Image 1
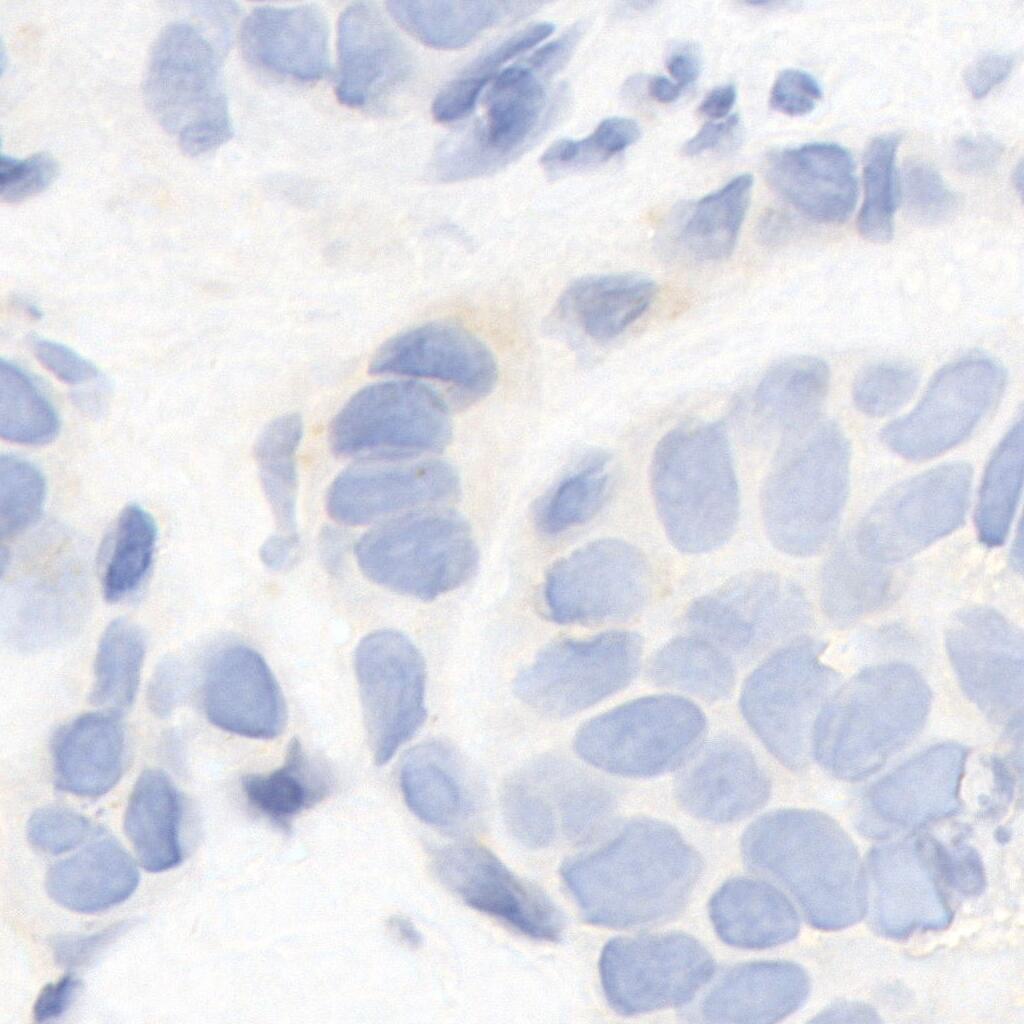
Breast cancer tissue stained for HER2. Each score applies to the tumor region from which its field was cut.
HER2 score of the region: 0 (negative).
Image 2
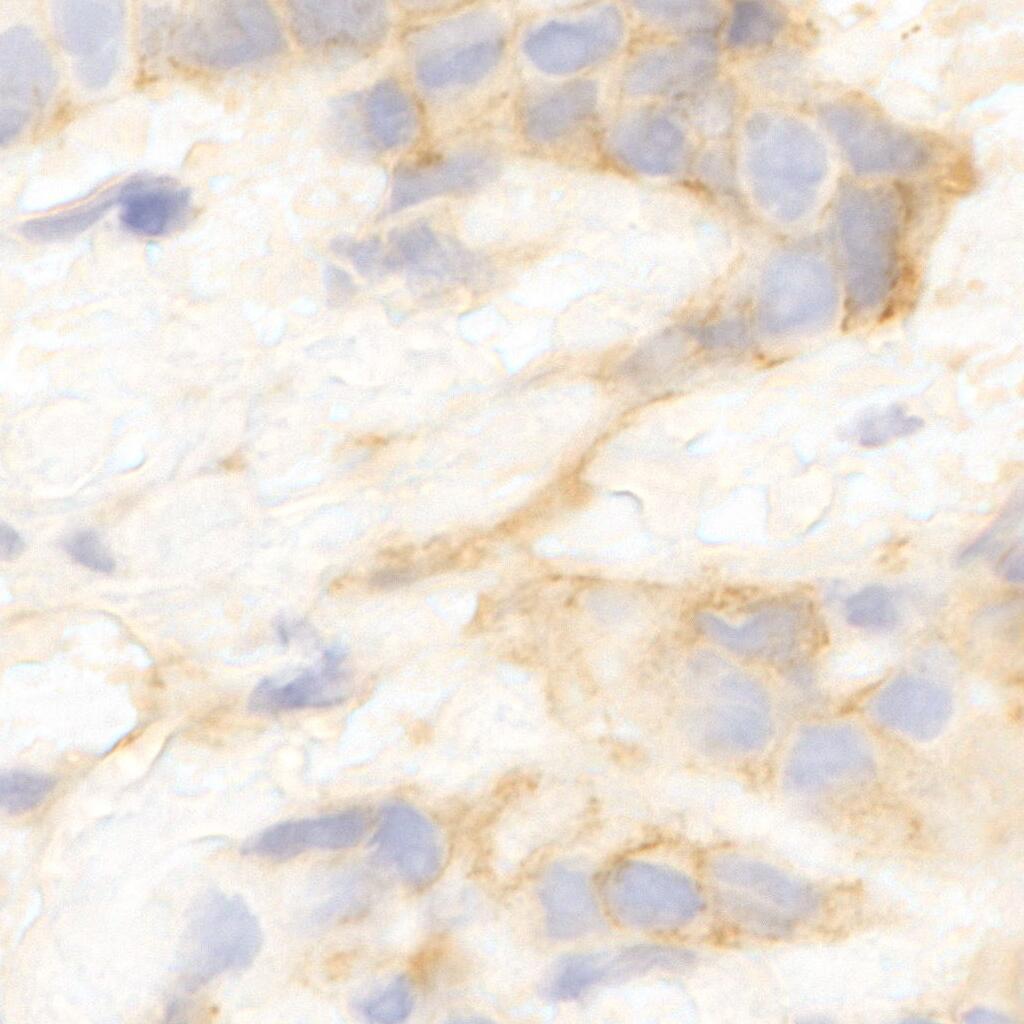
The region scores 1+, which is negative.